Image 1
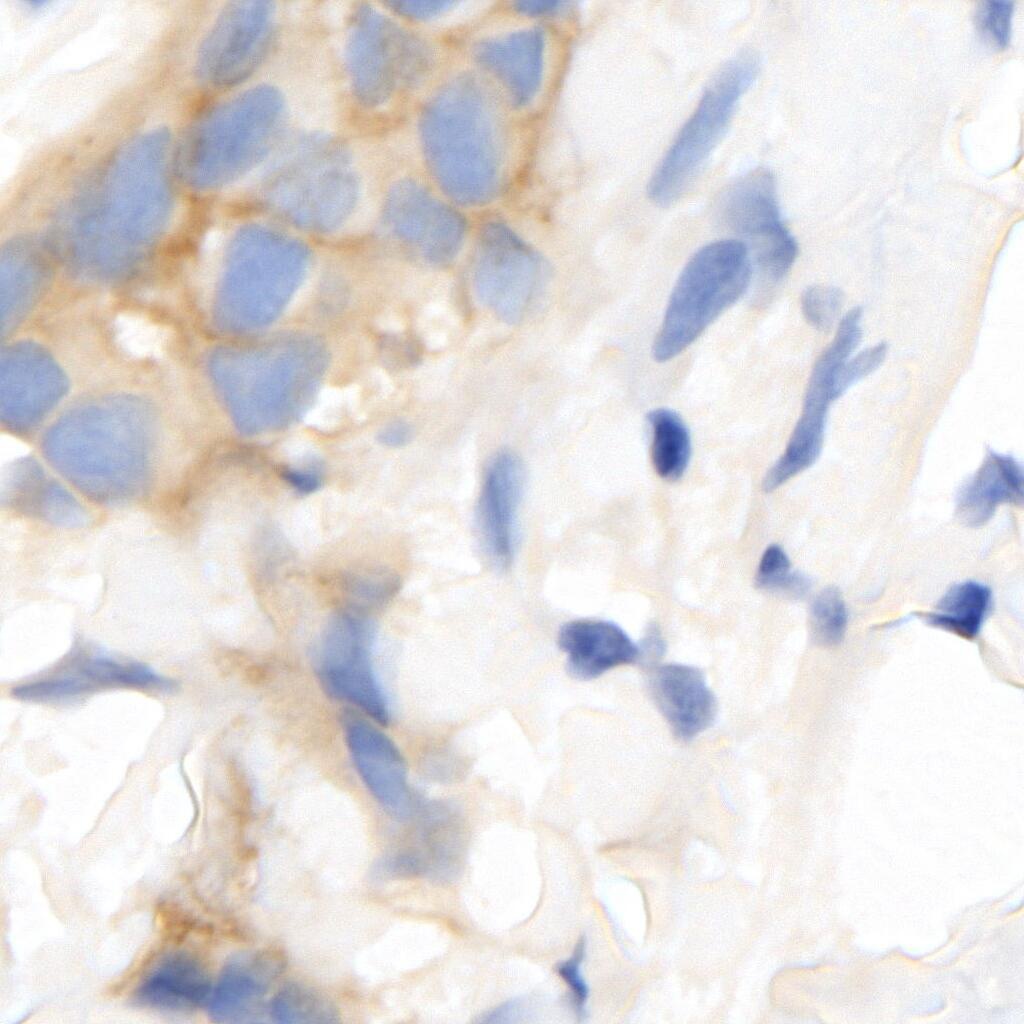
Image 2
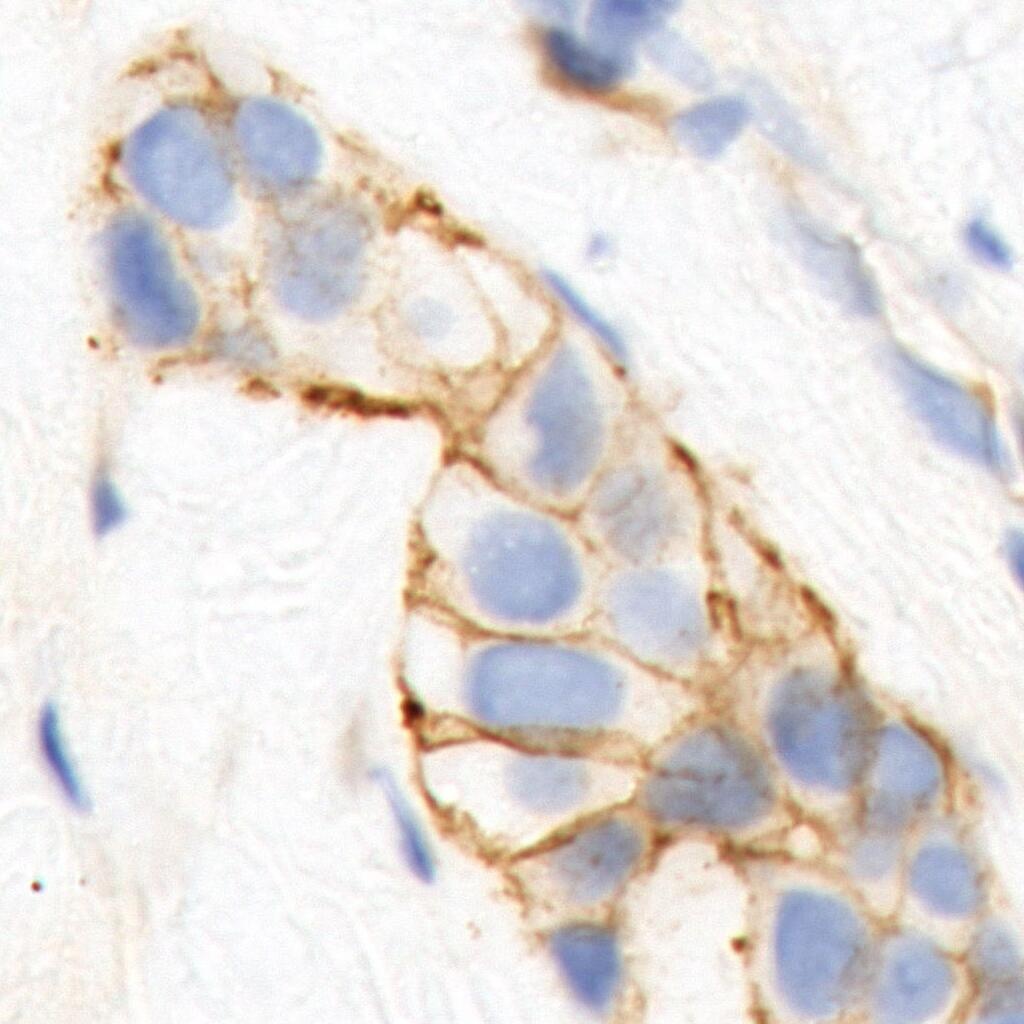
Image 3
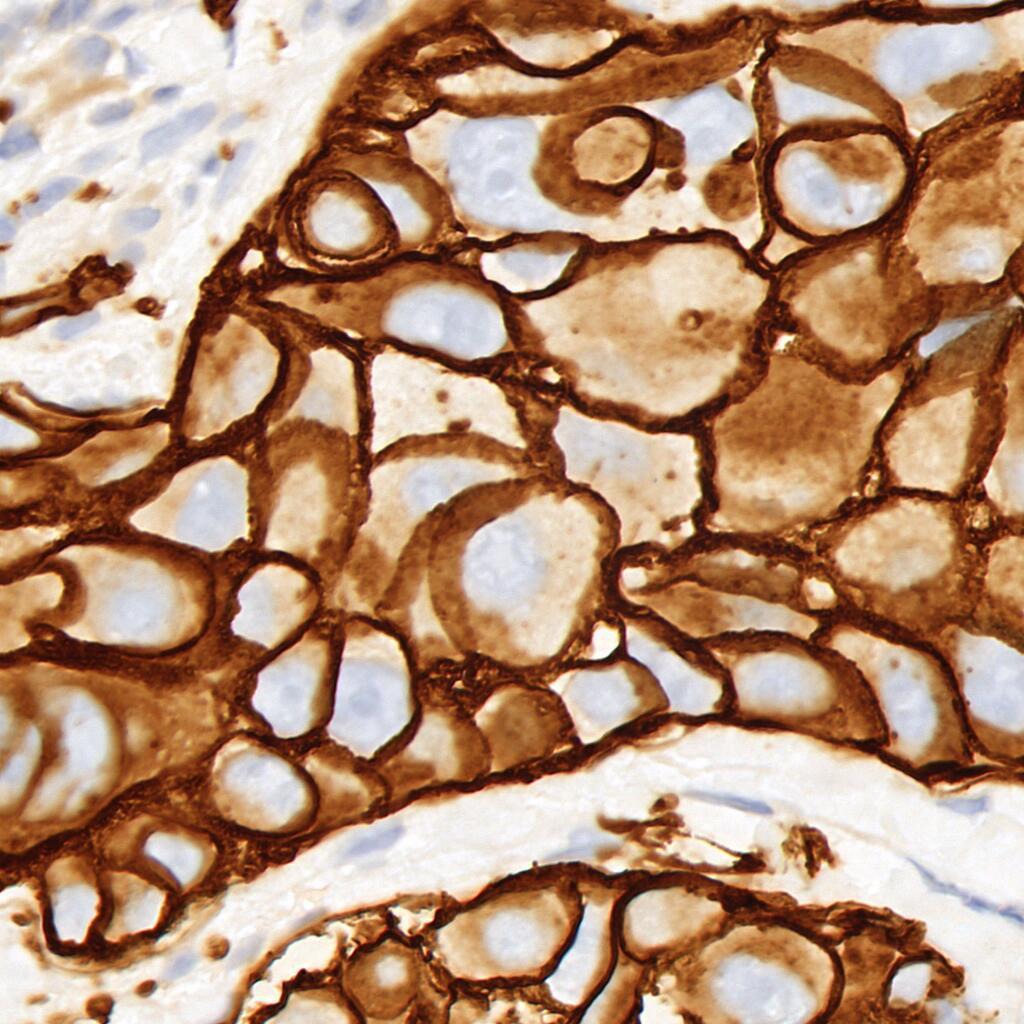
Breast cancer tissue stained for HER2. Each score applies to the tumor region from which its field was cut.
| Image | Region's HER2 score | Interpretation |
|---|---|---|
| 1 | 1+ | negative |
| 2 | 2+ | equivocal |
| 3 | 3+ | positive |